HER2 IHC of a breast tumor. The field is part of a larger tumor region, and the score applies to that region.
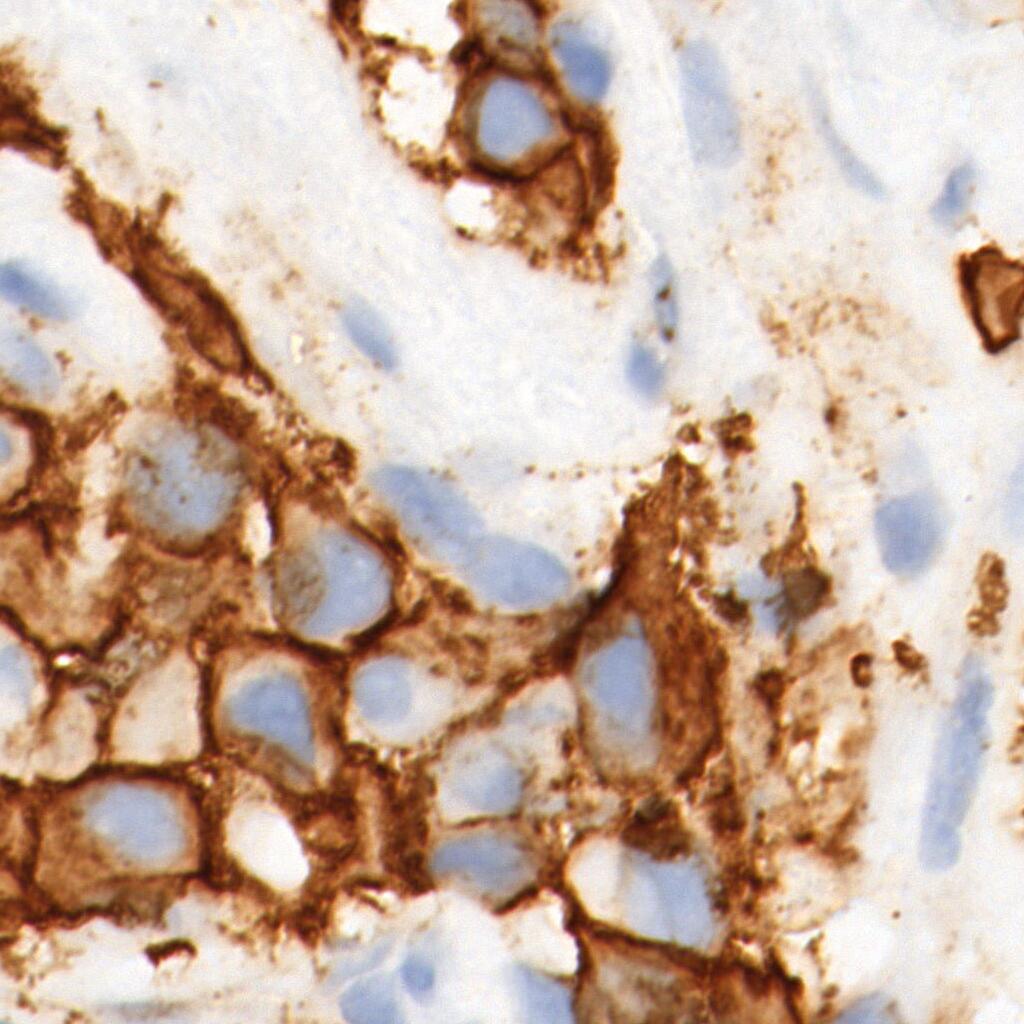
HER2 score of the region: 3+
Interpretation: positive